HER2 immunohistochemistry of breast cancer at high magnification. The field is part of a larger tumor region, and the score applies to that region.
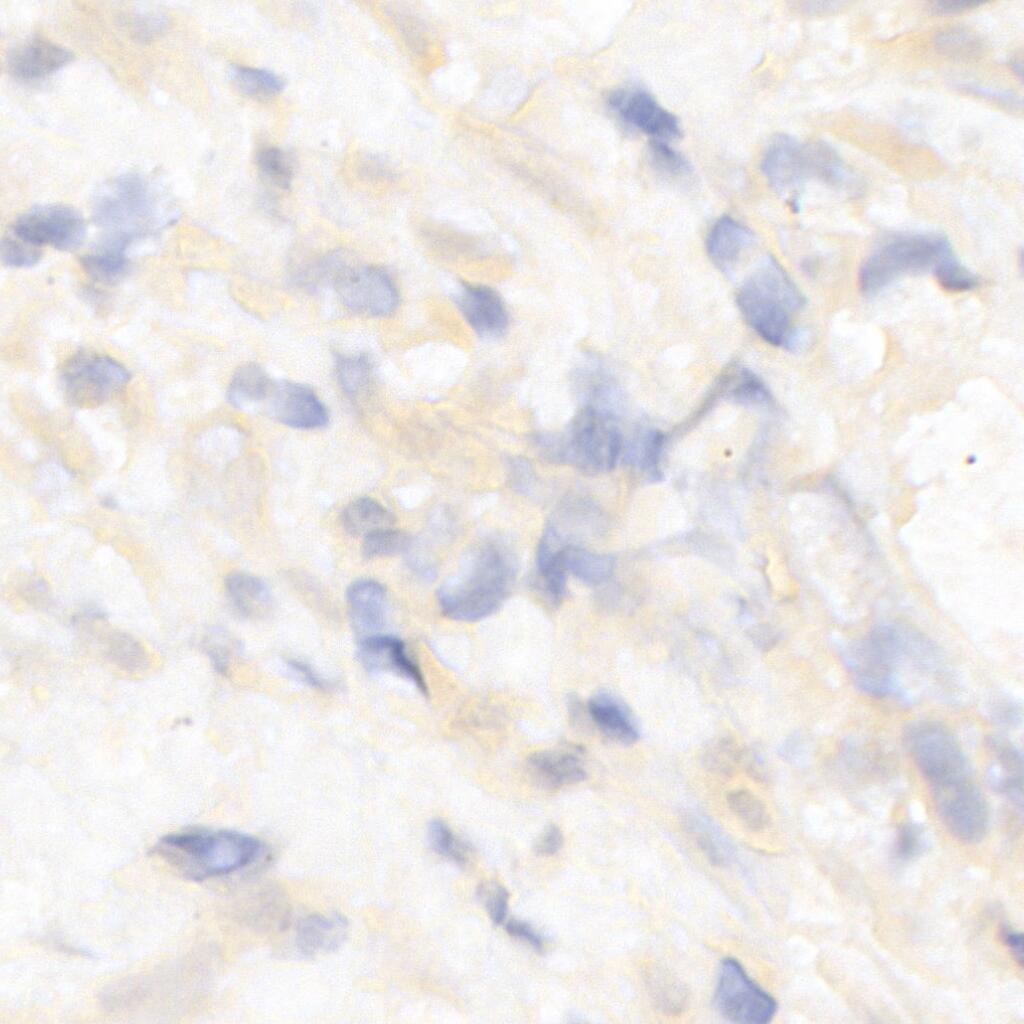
{"region_her2_ihc_score": "0", "interpretation": "negative"}